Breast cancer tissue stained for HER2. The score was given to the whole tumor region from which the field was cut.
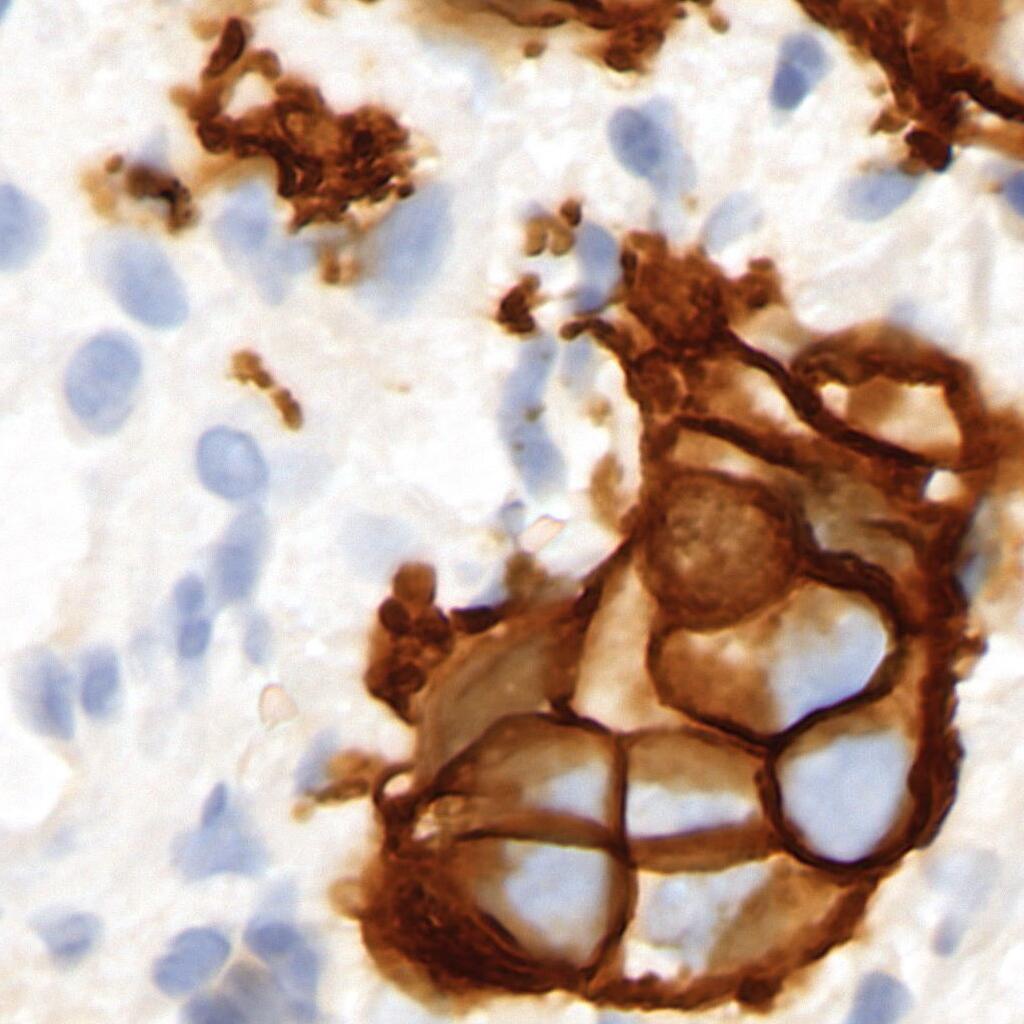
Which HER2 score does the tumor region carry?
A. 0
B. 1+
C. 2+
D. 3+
D. 3+